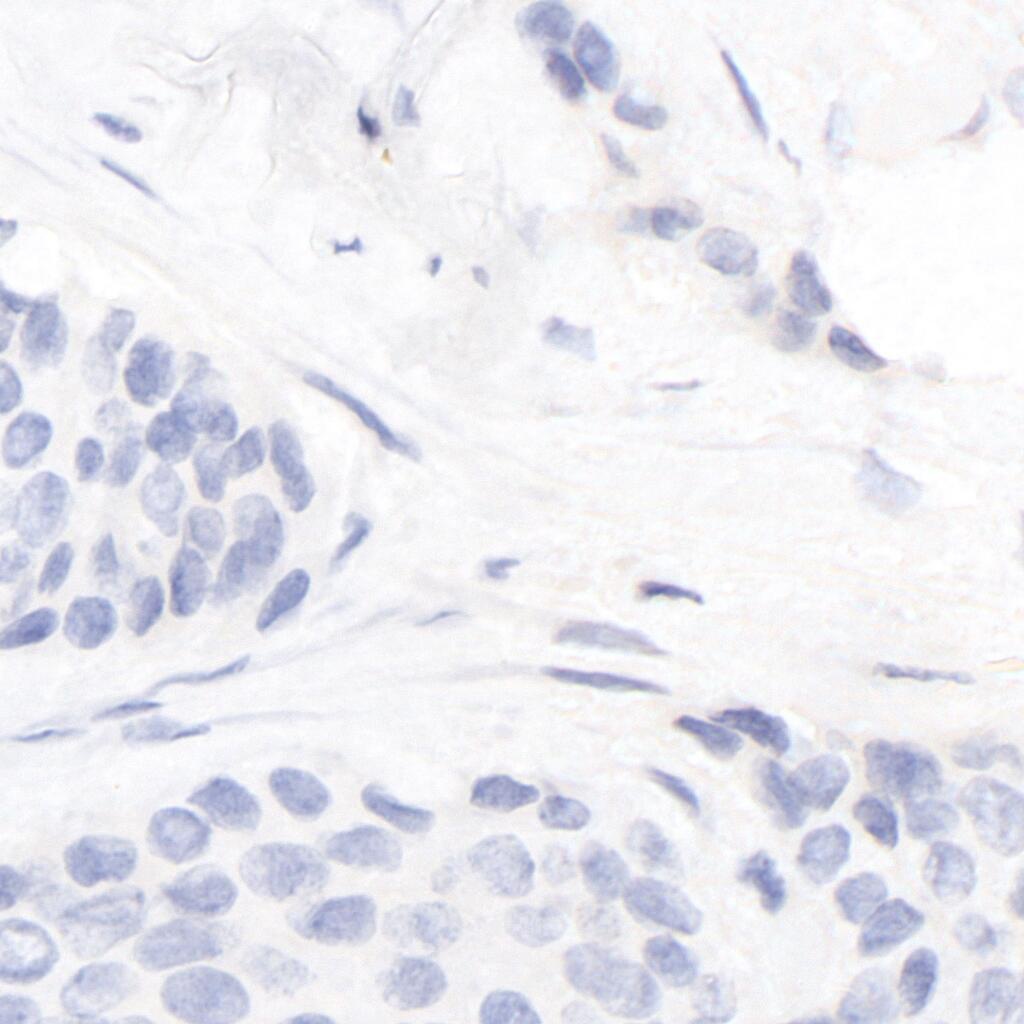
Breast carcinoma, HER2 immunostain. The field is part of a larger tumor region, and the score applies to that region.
Region's HER2 IHC score: 0
Interpretation: negative